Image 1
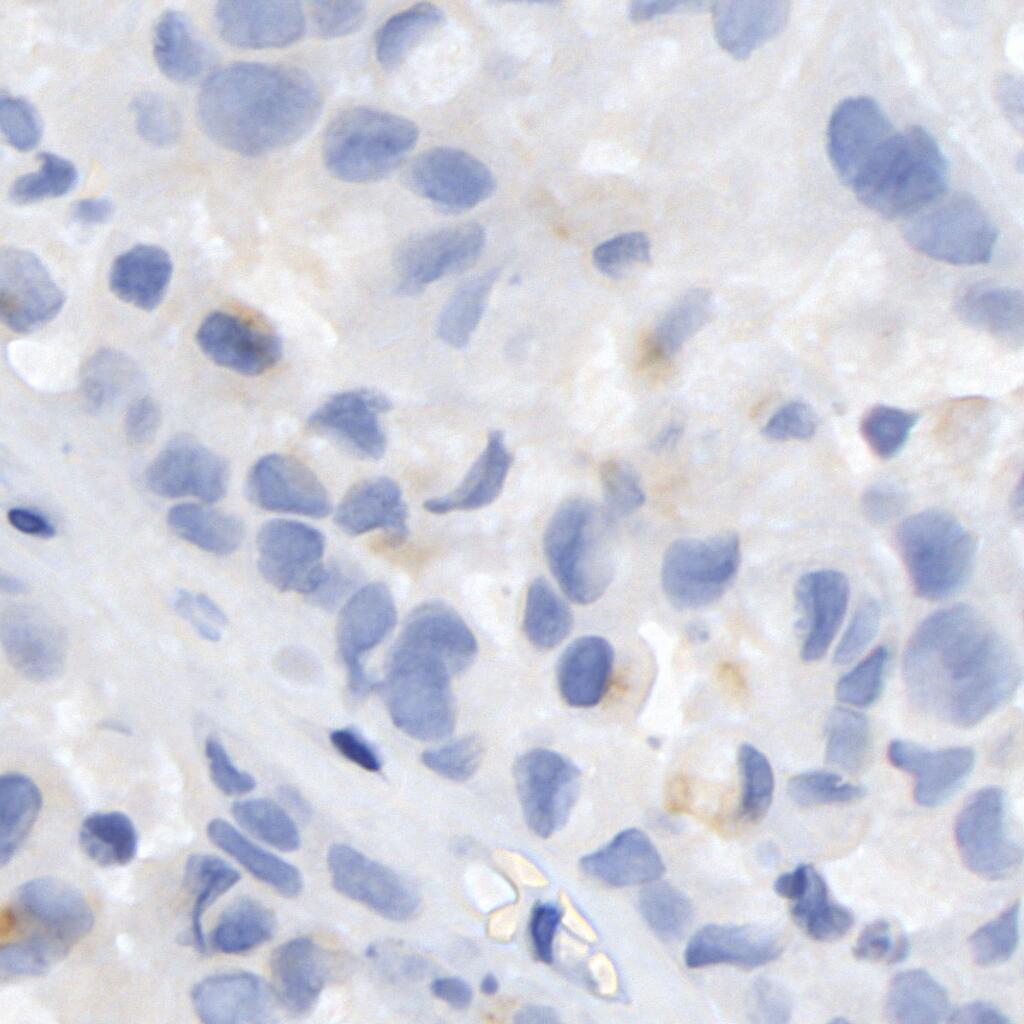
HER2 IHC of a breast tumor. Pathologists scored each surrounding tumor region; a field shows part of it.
The region is negative for HER2 by immunohistochemistry (score 0).
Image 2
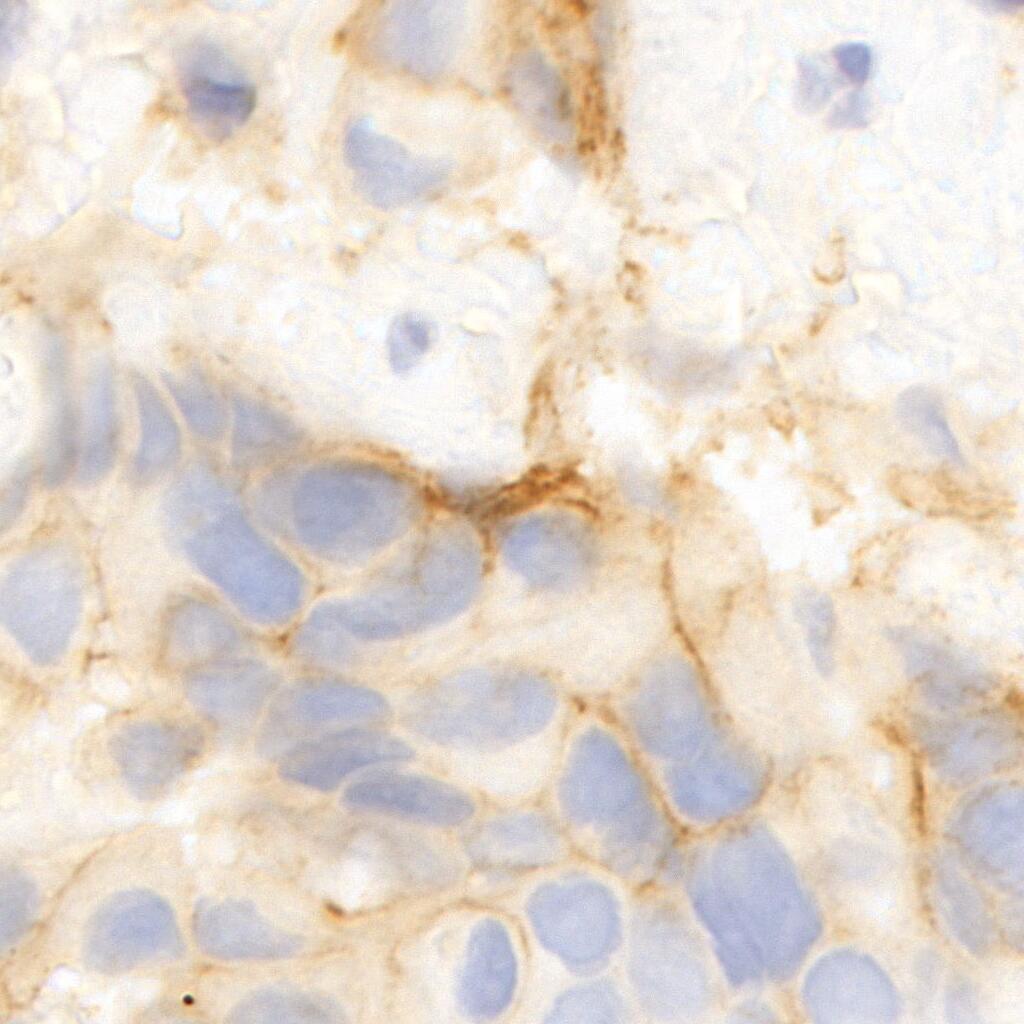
The region scores 1+, which is negative.